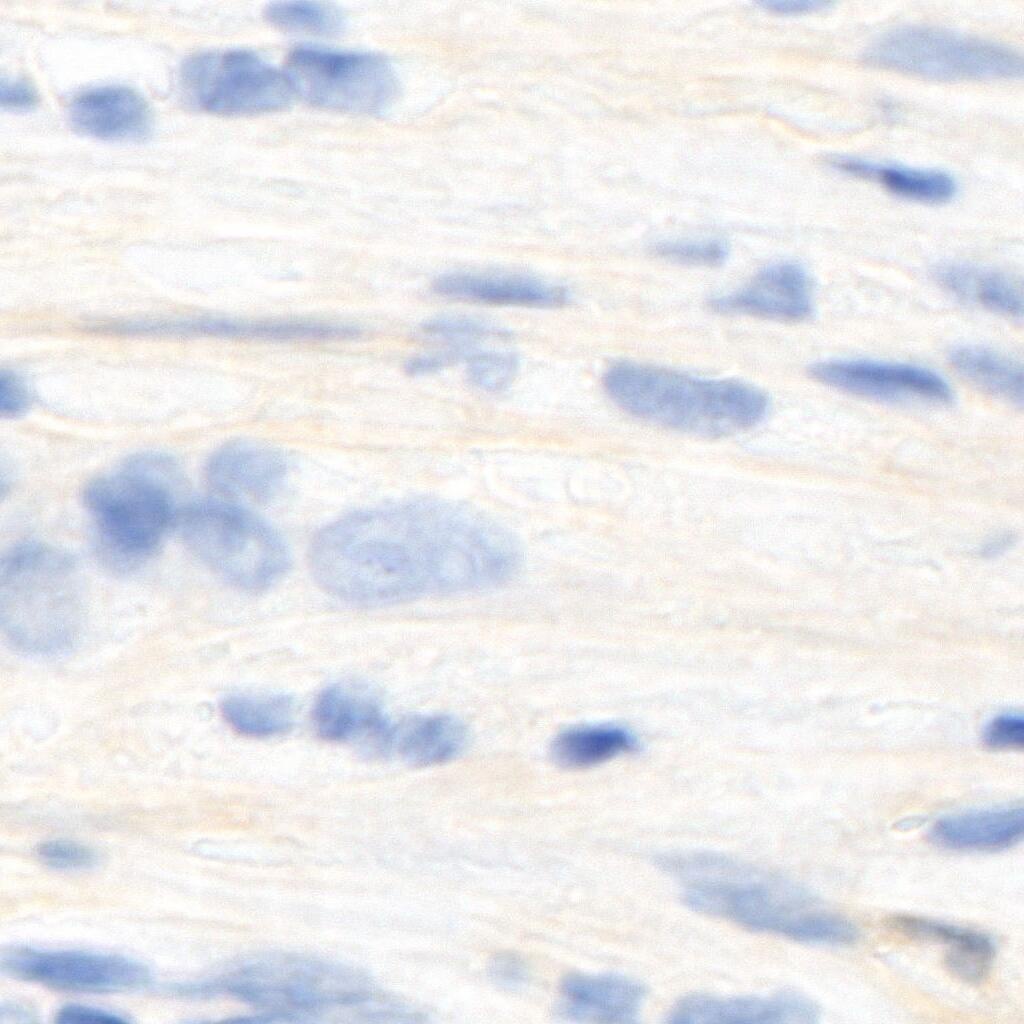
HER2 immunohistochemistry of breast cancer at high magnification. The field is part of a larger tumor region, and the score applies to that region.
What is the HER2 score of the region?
Region's HER2 IHC score: 0 (negative).